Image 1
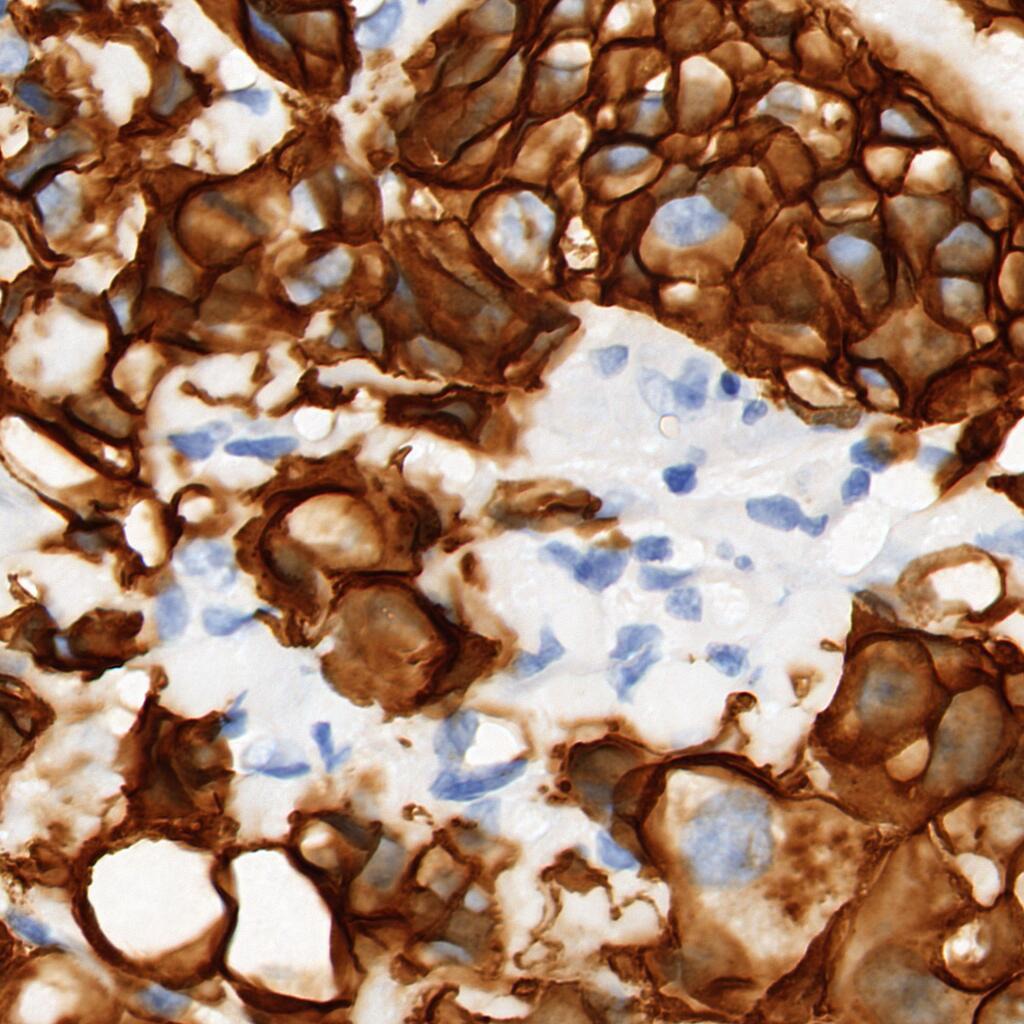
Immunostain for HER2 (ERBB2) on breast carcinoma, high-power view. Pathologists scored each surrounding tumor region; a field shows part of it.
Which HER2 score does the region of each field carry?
The region scores 3+, a score defined as strong, complete circumferential membrane staining in more than 10% of tumor cells. The result is positive. One field does not decide a patient's score, which is read over all tumor cells in the specimen.
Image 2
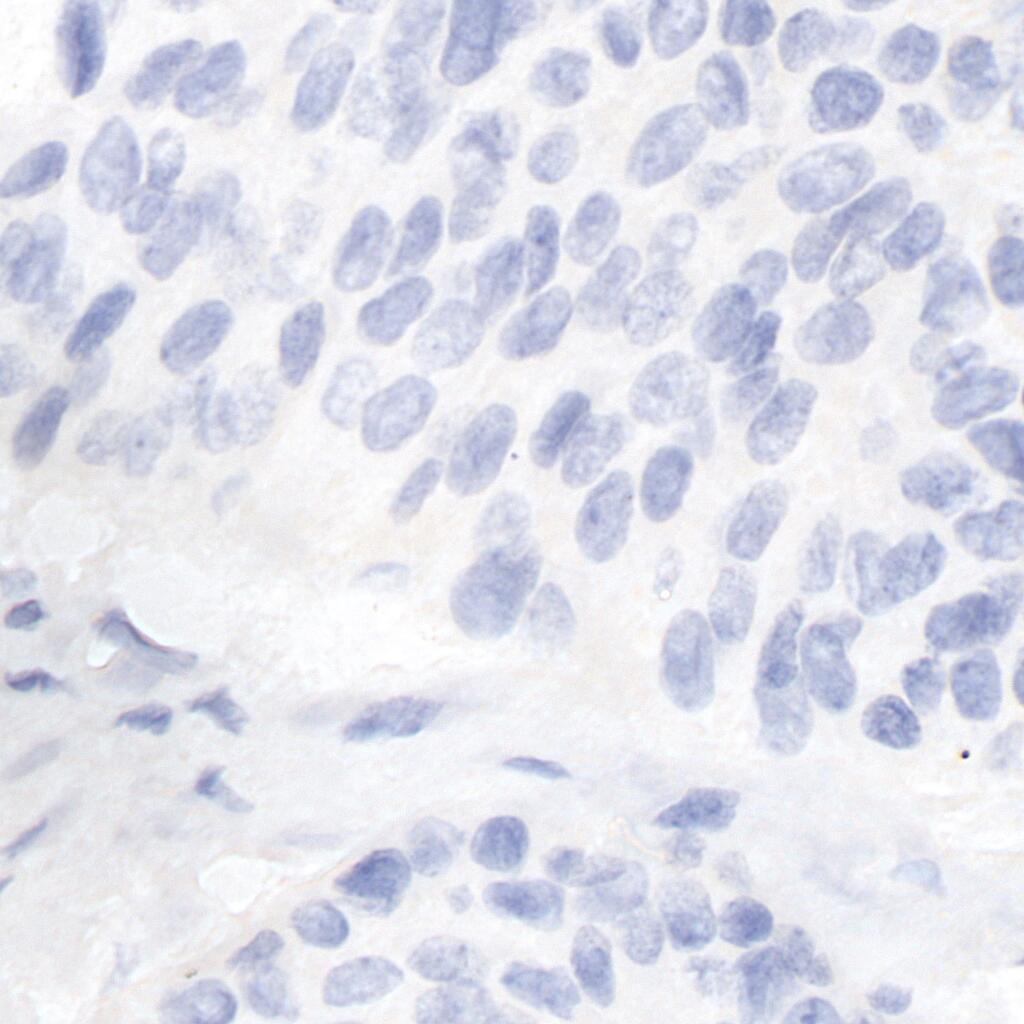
IHC score of the tumor region: 0, negative.